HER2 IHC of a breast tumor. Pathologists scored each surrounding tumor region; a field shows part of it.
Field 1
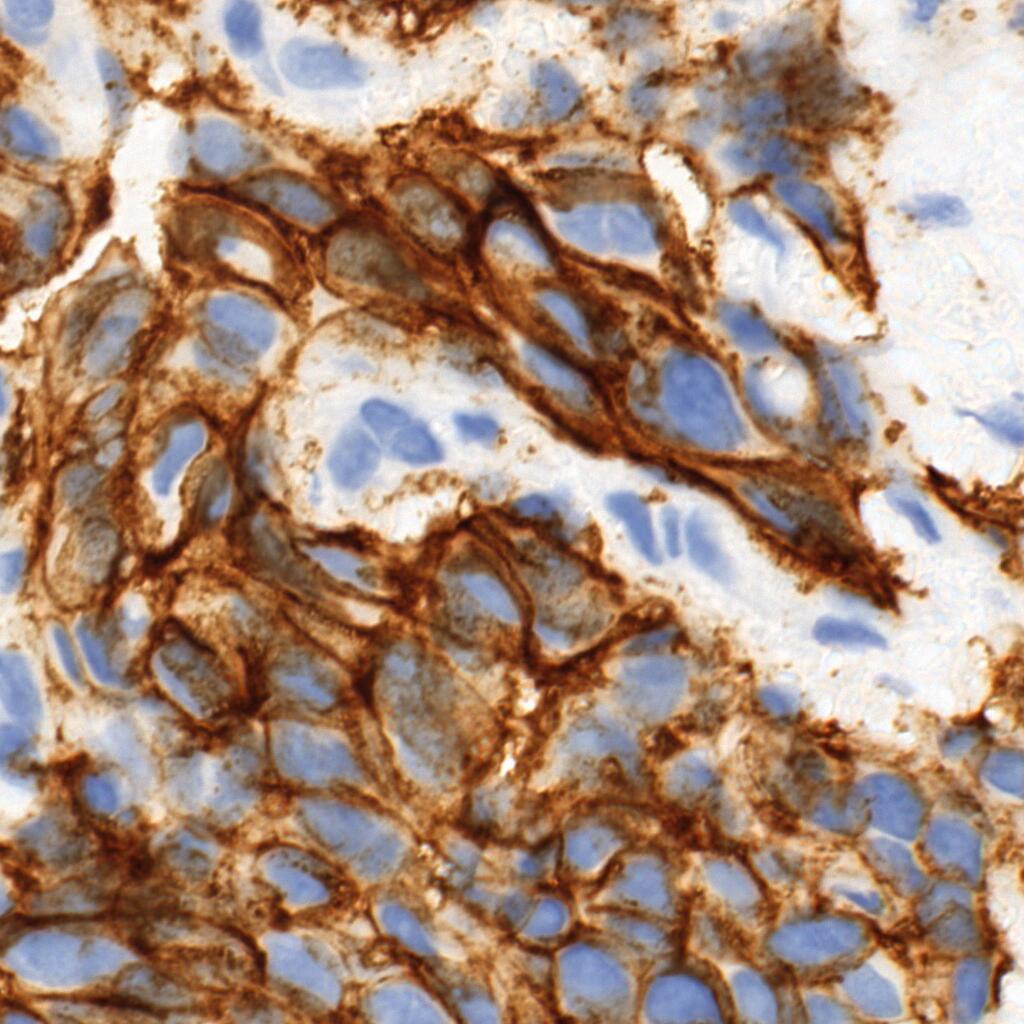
IHC score of the tumor region: 3+, positive.
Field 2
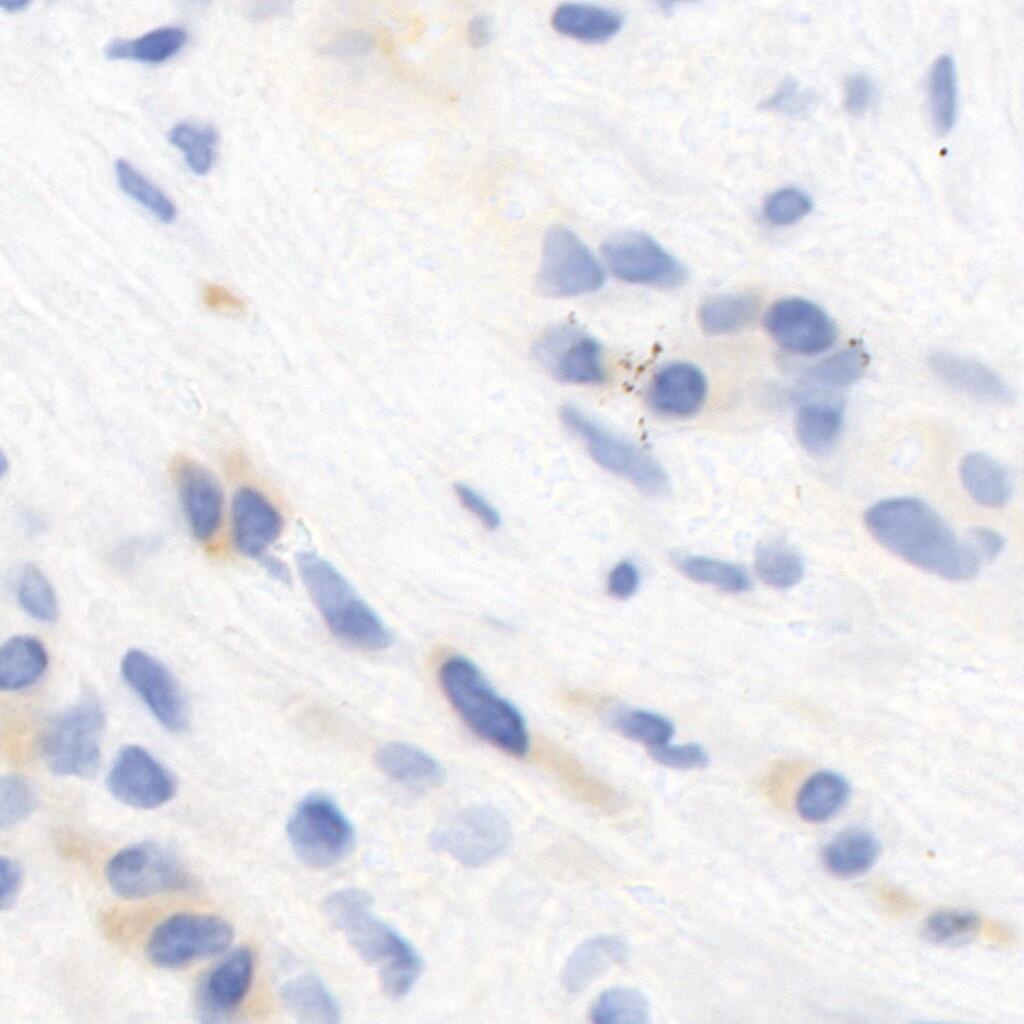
IHC score of the tumor region: 0, negative.